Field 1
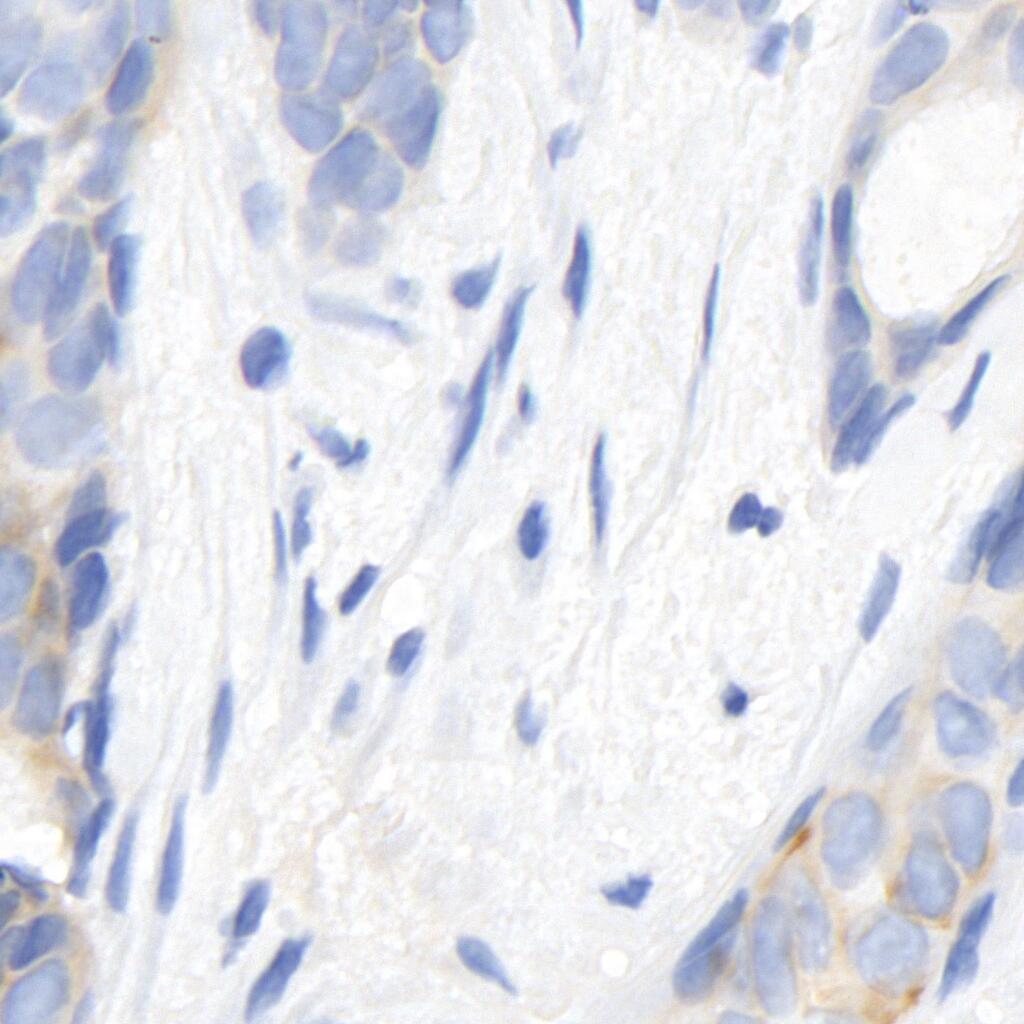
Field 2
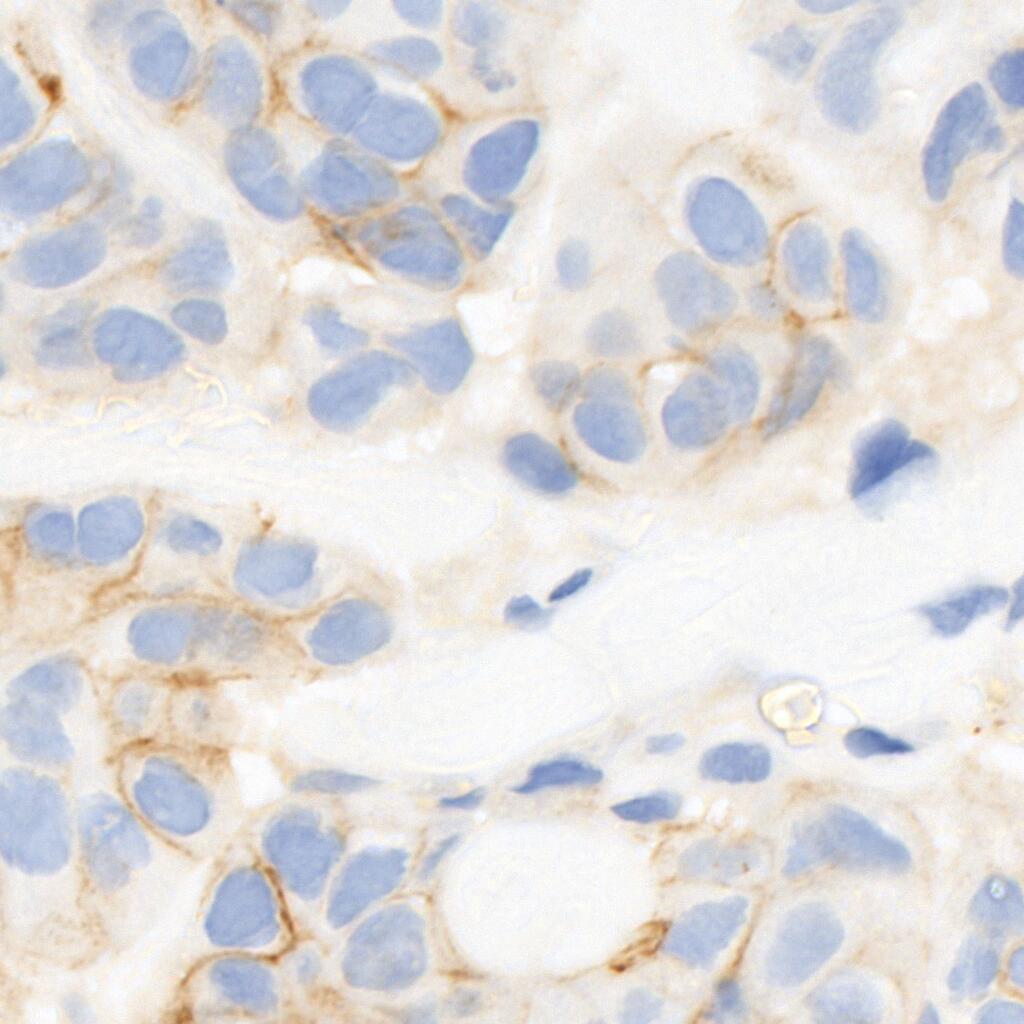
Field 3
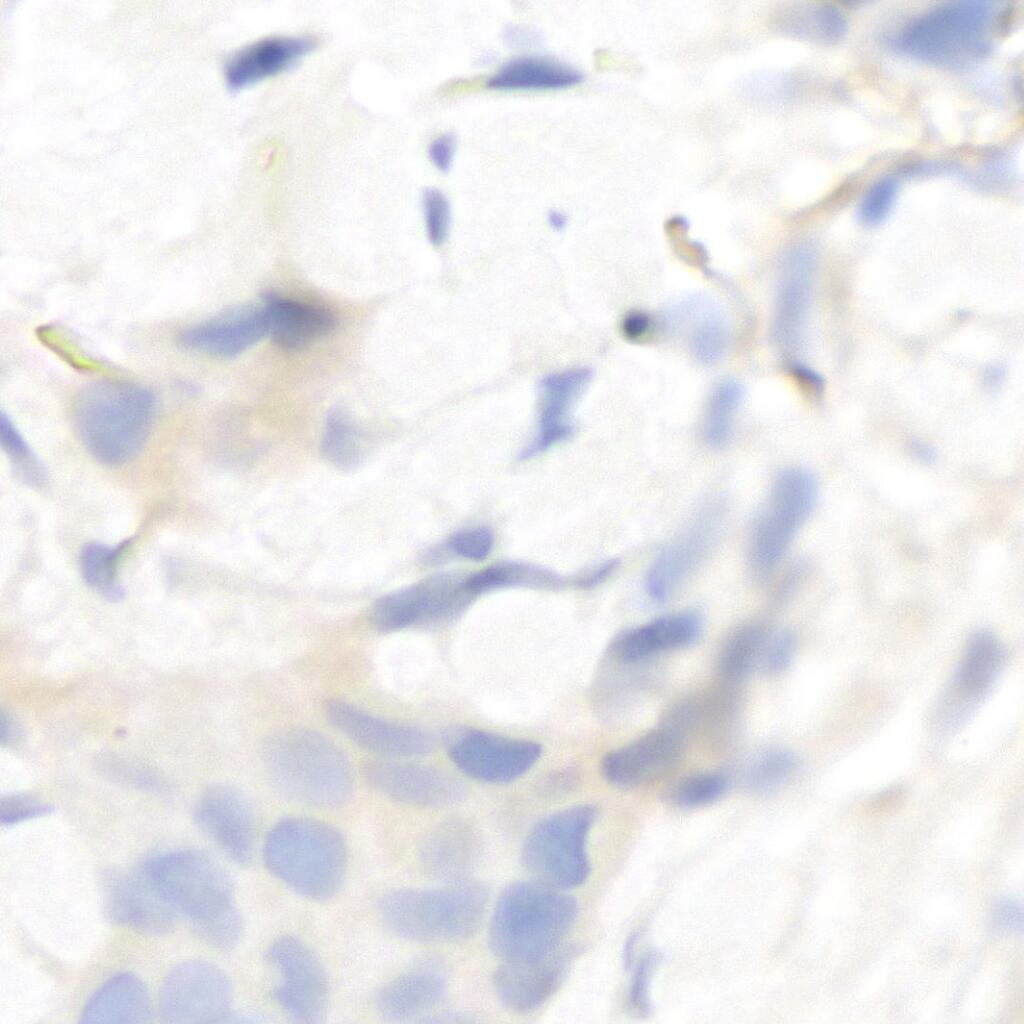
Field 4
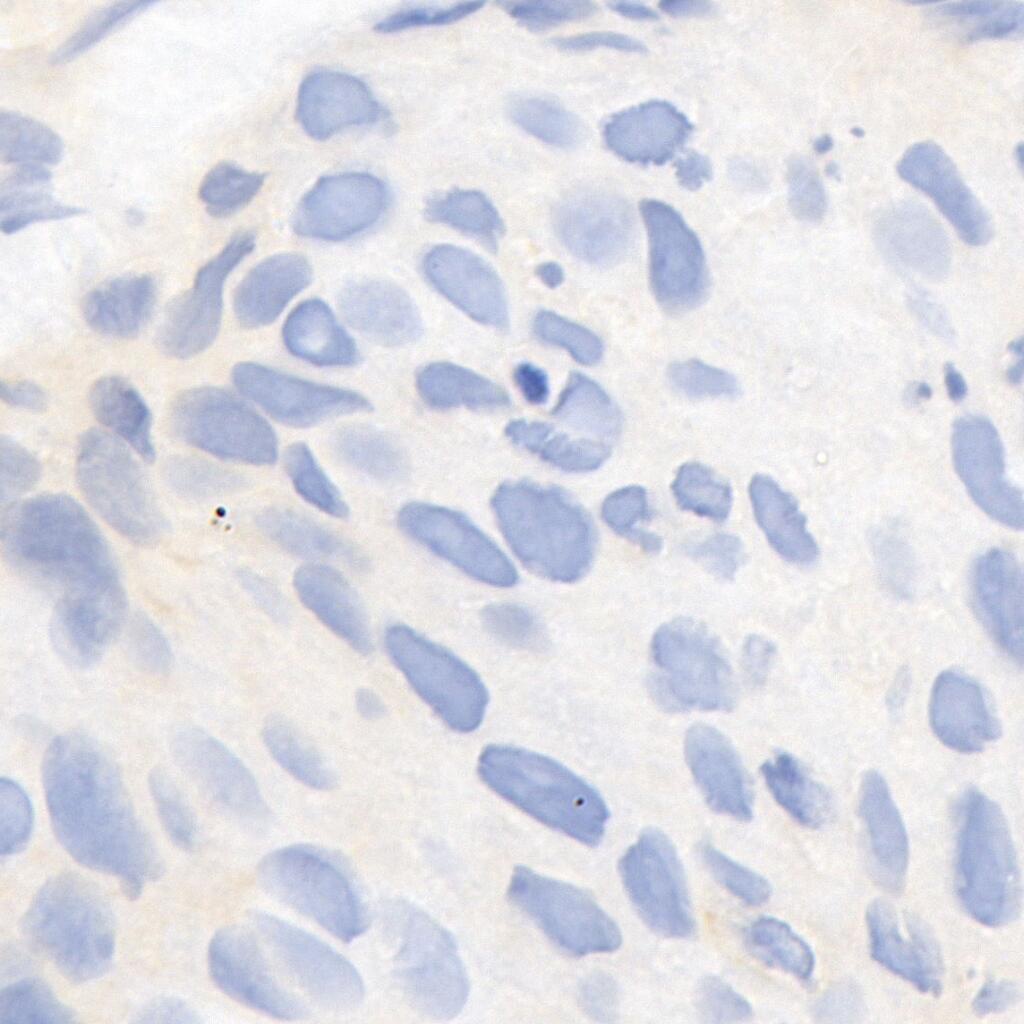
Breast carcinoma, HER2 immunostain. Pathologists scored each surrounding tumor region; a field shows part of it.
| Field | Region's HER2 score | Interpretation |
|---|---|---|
| 1 | 1+ | negative |
| 2 | 1+ | negative |
| 3 | 0 | negative |
| 4 | 0 | negative |